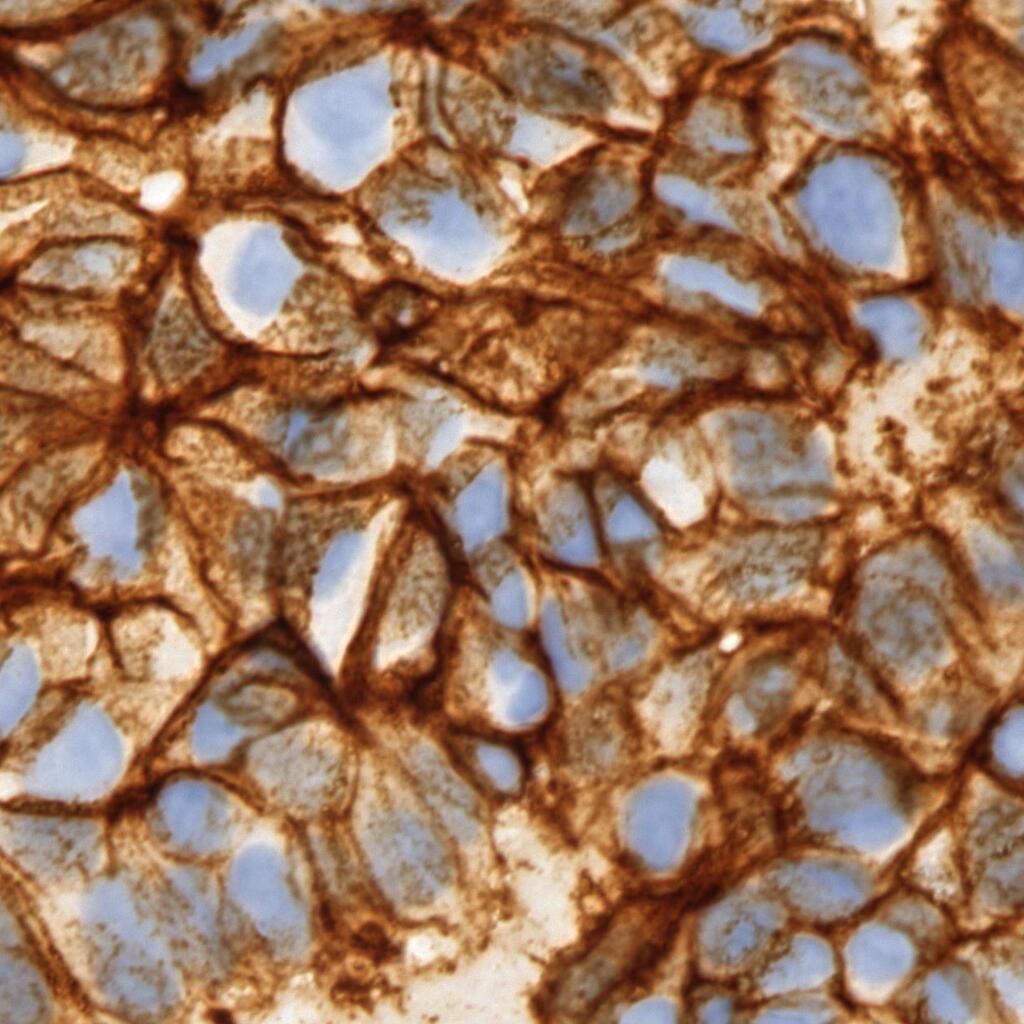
HER2 immunohistochemistry of breast cancer at high magnification.
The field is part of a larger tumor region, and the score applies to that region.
IHC score of the tumor region: 3+, positive.